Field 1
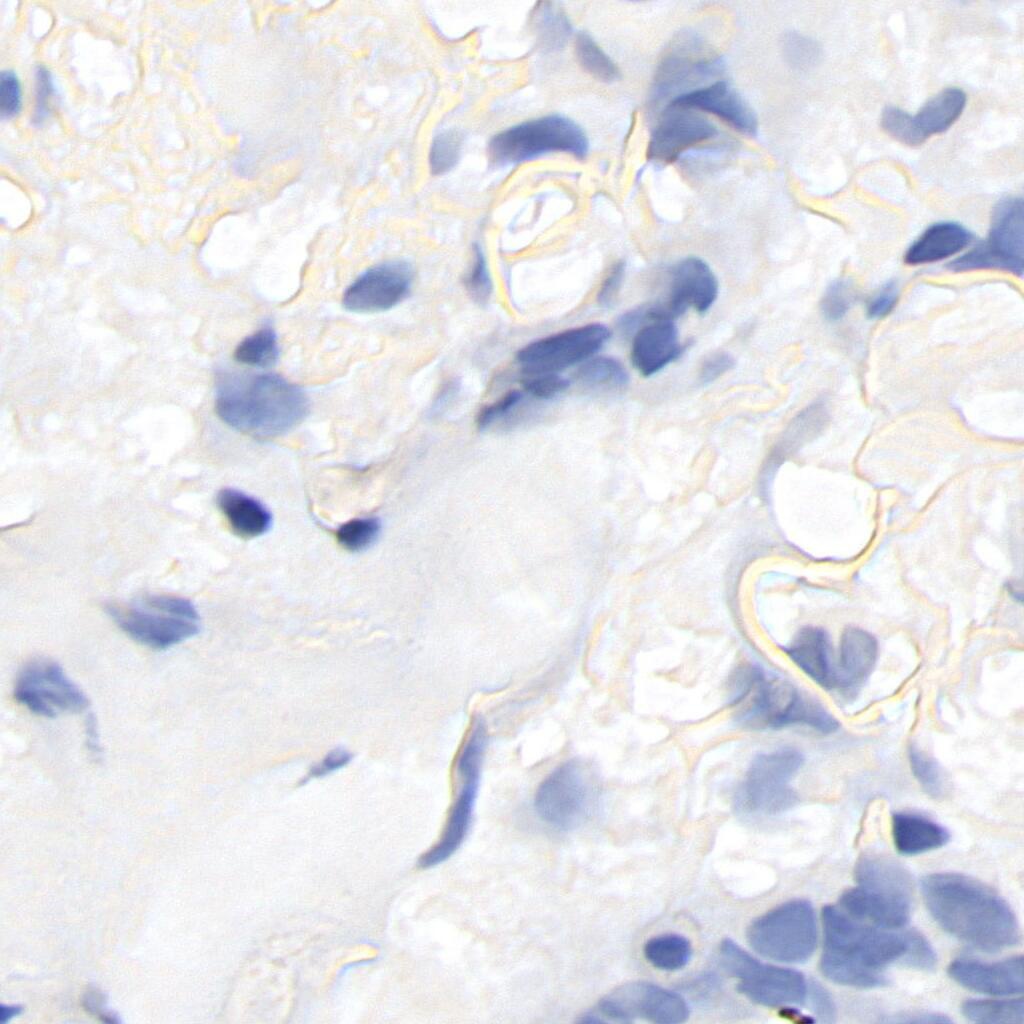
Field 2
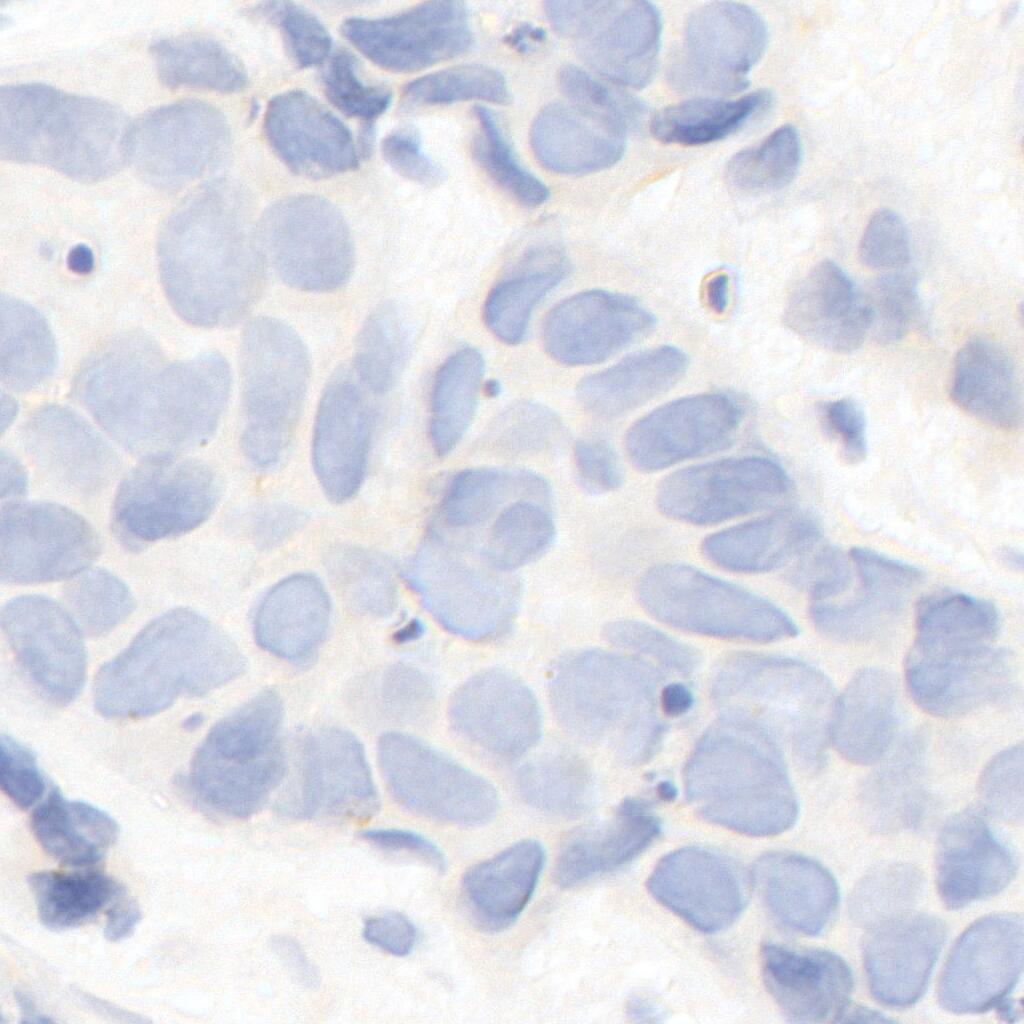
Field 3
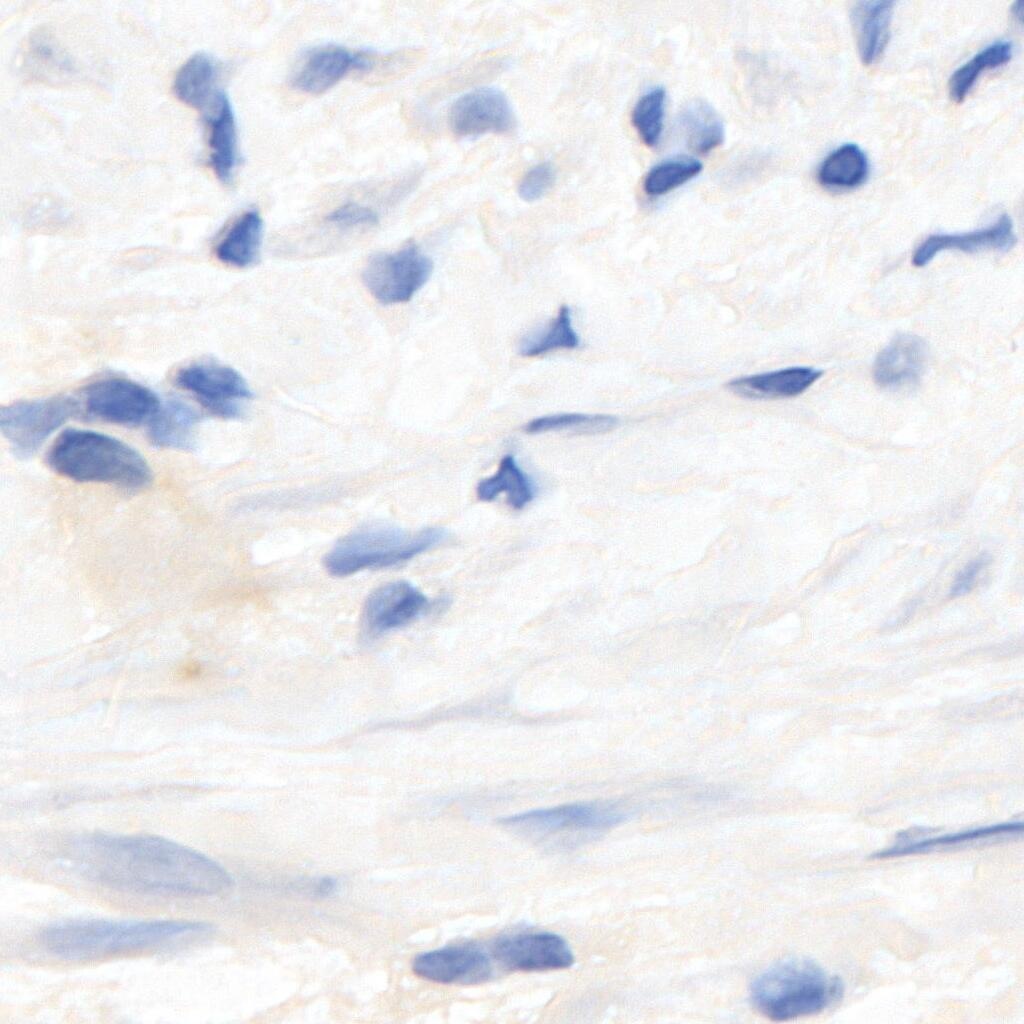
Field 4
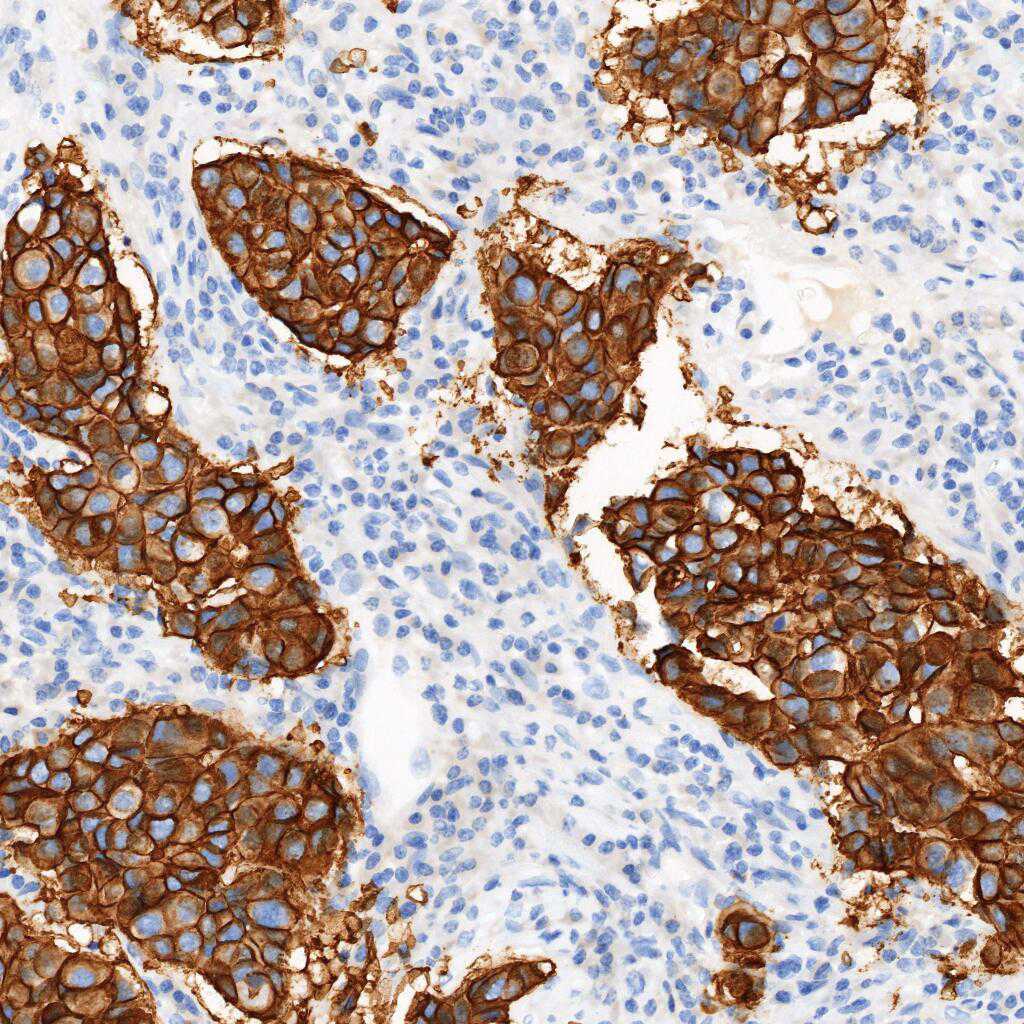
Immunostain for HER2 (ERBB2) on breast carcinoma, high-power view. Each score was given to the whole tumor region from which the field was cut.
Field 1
IHC score of the tumor region: 0
Interpretation: negative
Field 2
Region's HER2 IHC score: 0
Interpretation: negative
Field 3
IHC score of the tumor region: 0
Interpretation: negative
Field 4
Region's HER2 IHC score: 3+
Interpretation: positive